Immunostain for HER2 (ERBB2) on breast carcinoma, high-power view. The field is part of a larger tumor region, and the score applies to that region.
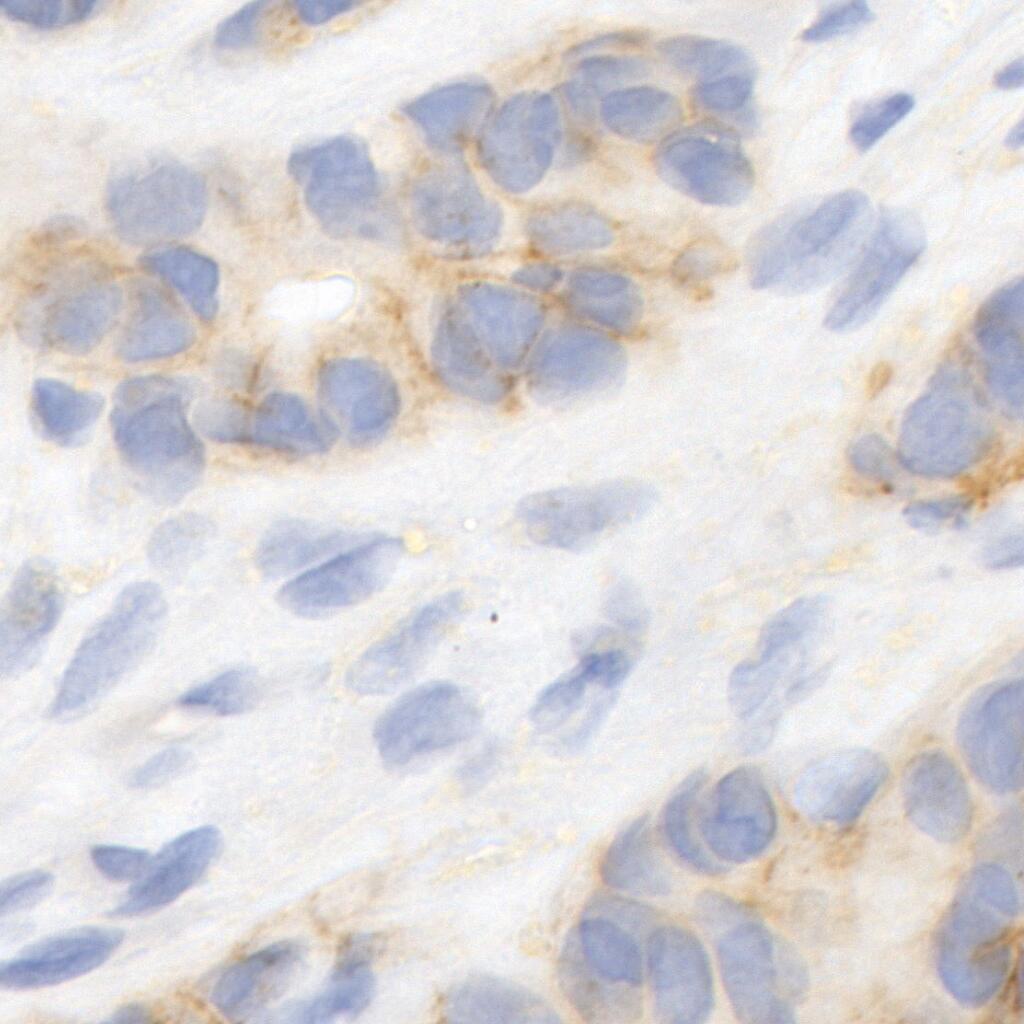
The region is negative for HER2 by immunohistochemistry (score 1+).